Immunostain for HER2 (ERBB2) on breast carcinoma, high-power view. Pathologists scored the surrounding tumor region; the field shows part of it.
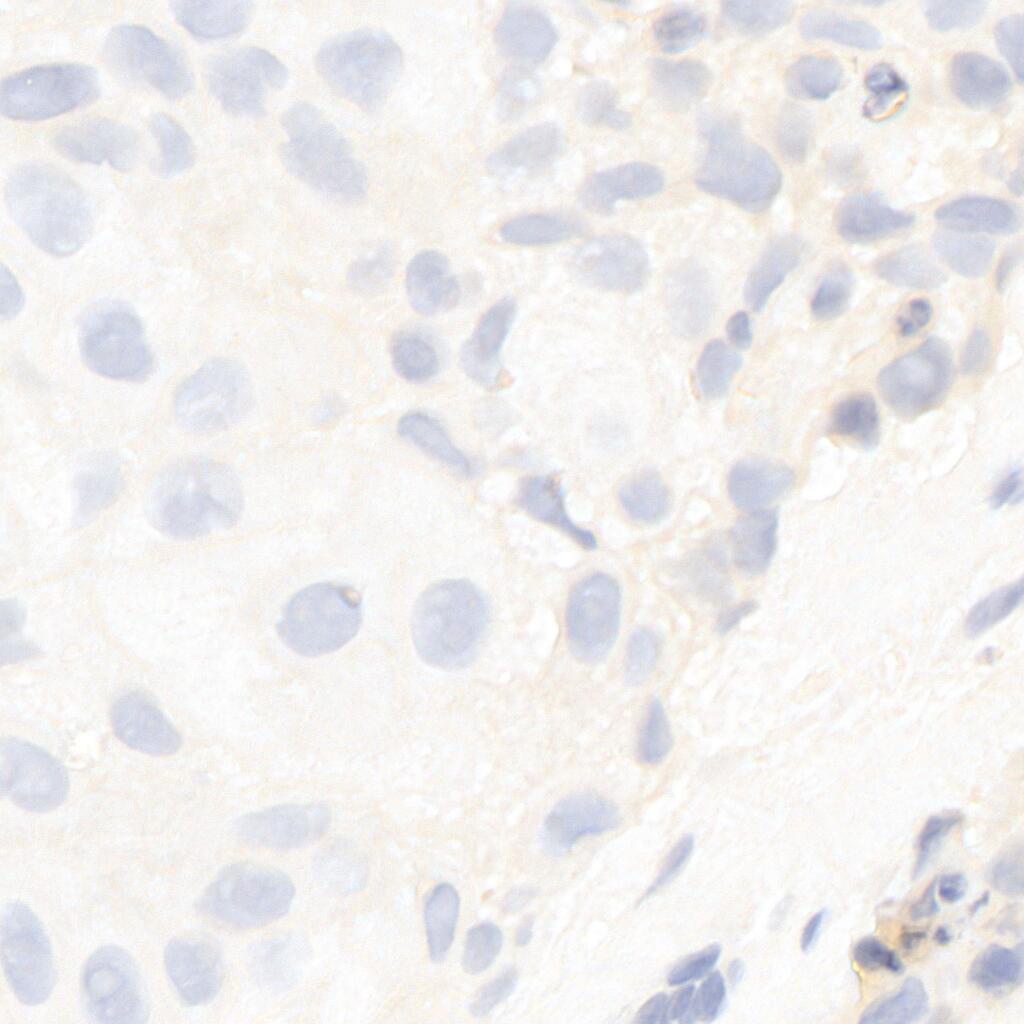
IHC score of the tumor region: 0
Interpretation: negative